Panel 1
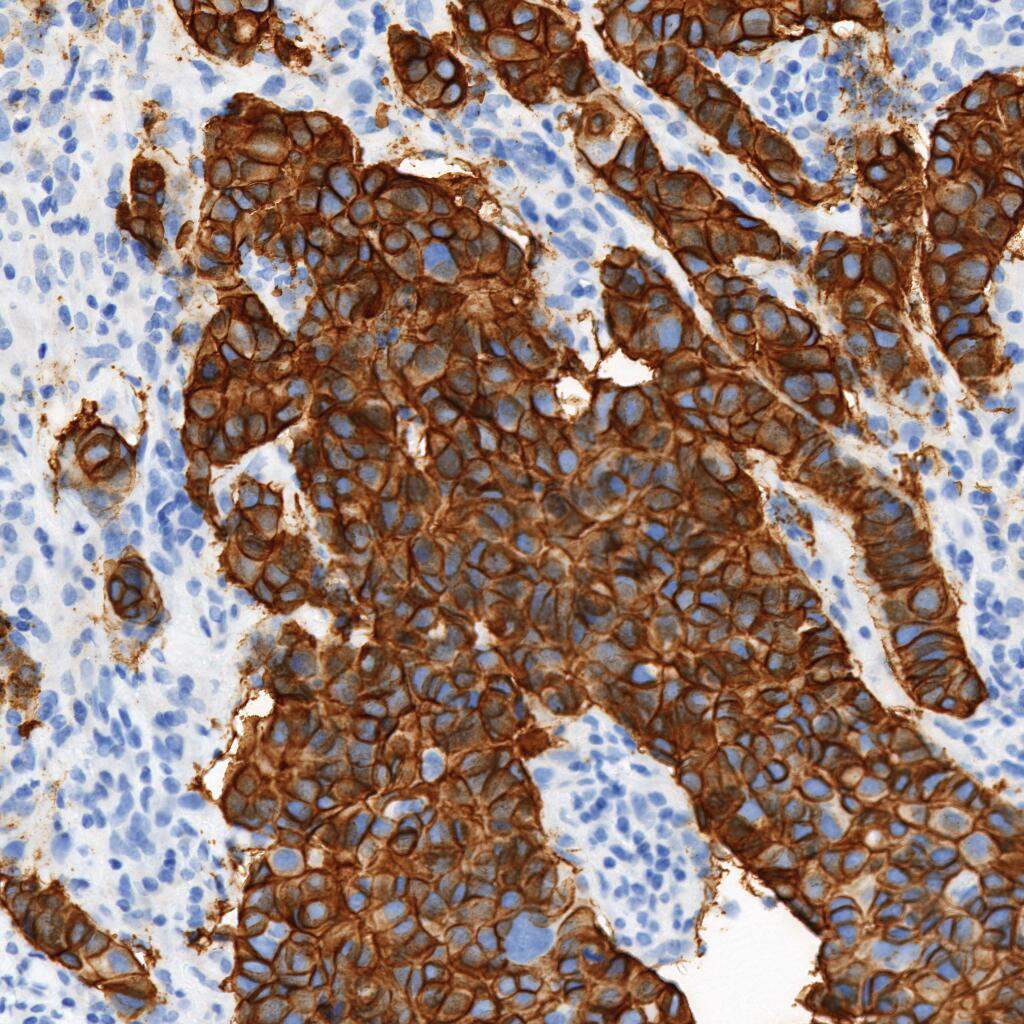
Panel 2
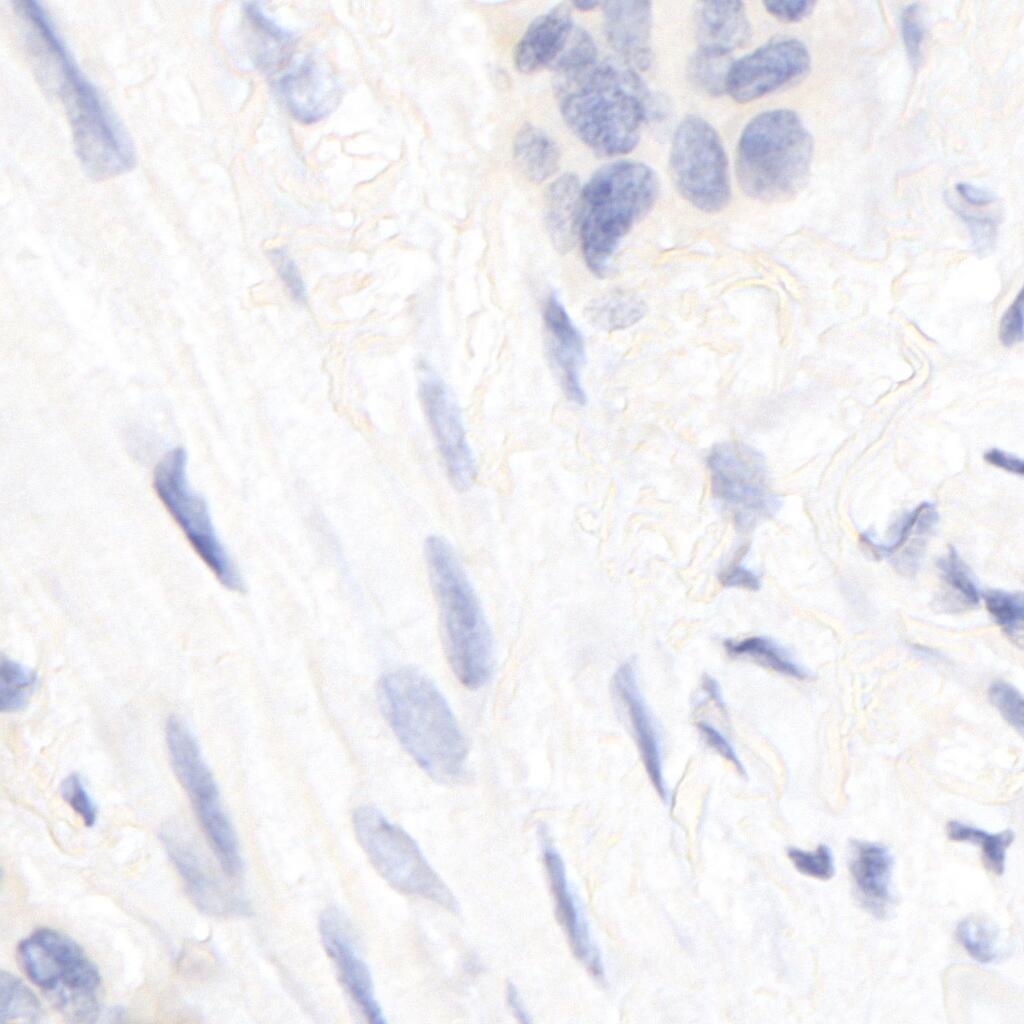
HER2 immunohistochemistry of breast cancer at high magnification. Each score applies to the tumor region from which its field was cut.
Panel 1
HER2 score of the region: 3+, positive. This score means intense, complete circumferential membrane staining in over 10% of tumor cells.
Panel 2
IHC score of the tumor region: 0, negative.